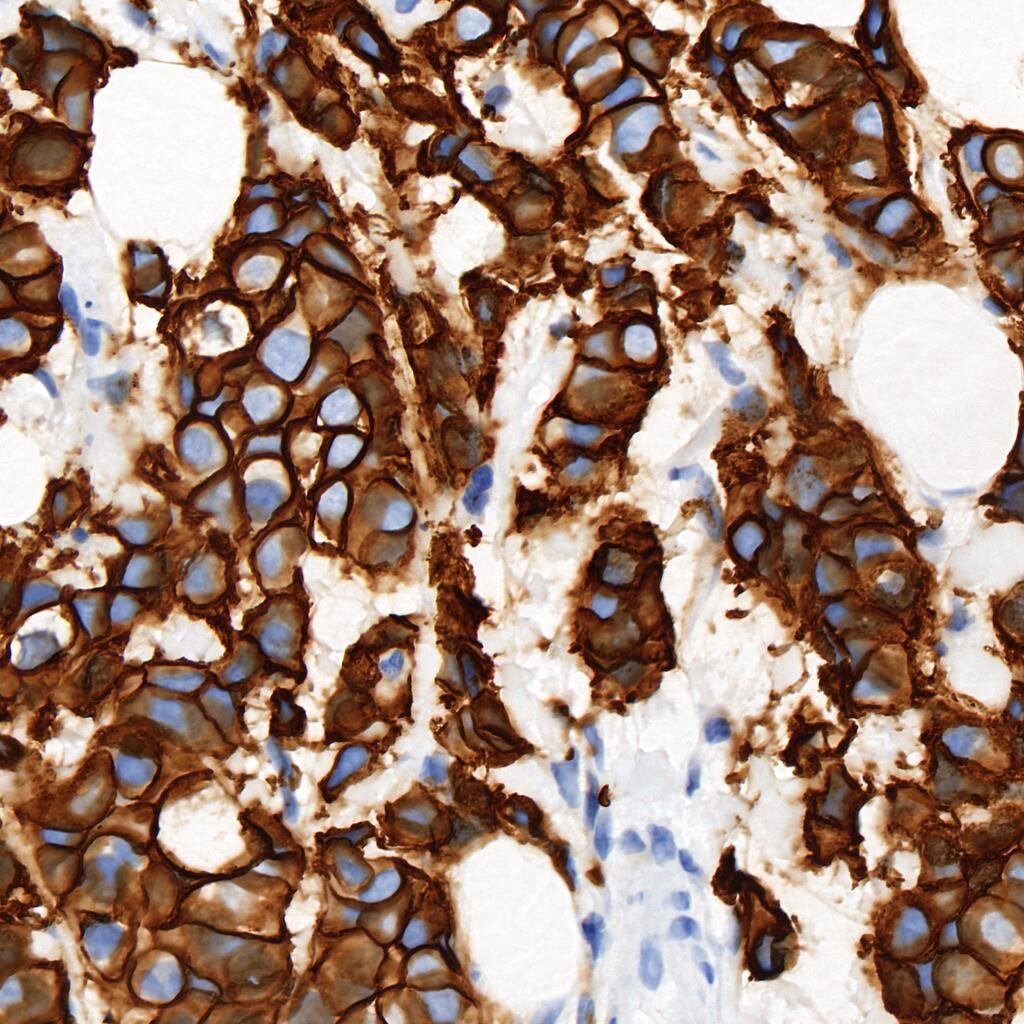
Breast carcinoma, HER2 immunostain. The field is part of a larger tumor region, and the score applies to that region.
{"region_her2_score": "3+", "interpretation": "positive"}